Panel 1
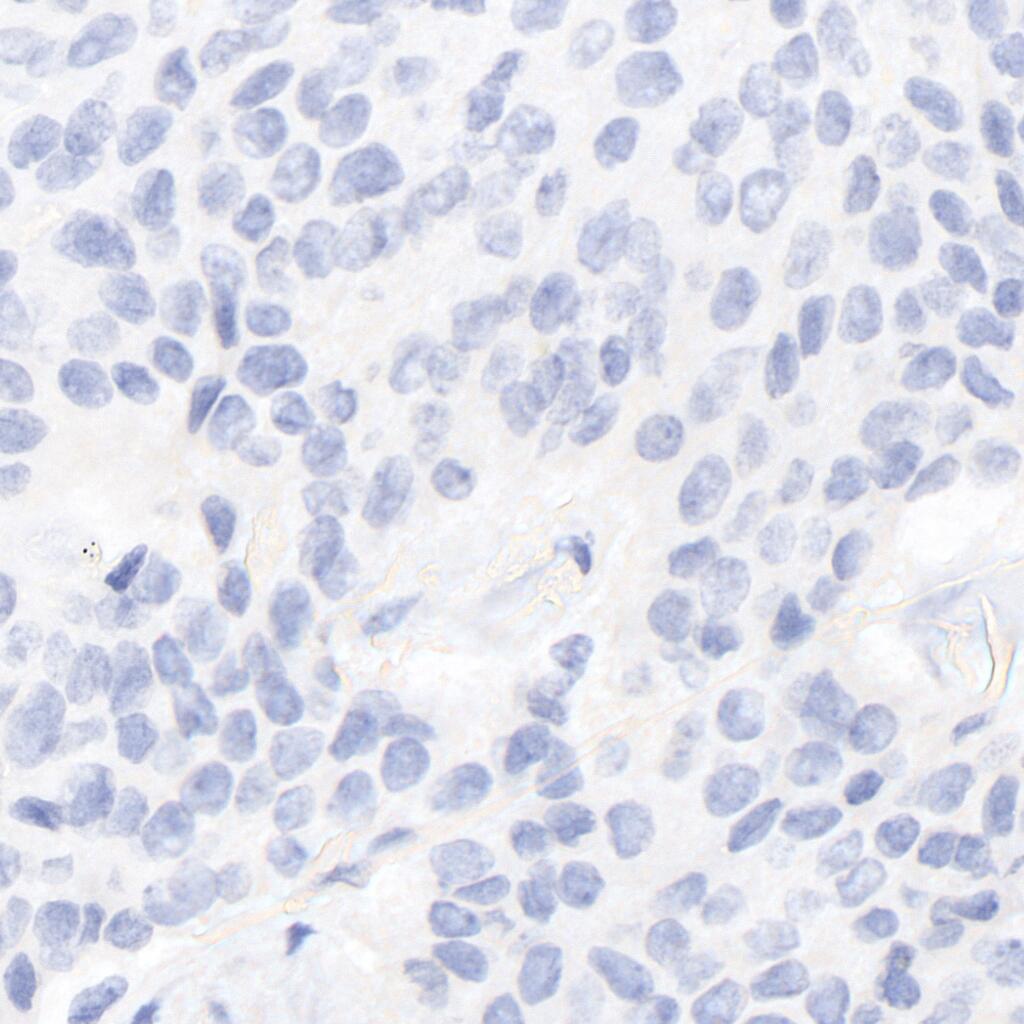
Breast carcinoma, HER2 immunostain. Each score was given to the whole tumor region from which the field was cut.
HER2 score of the region: 0, negative. A patient's HER2 score is read over the whole tumor, not one field.
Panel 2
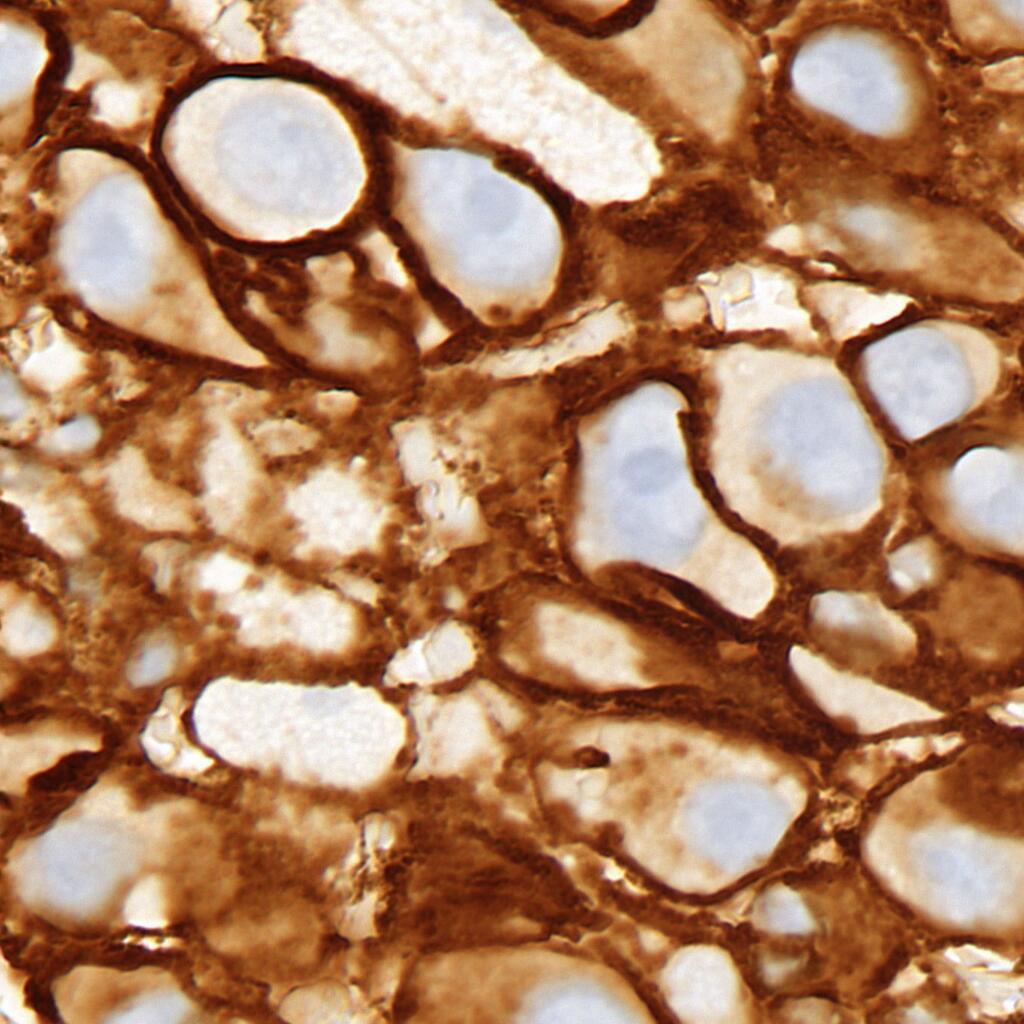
IHC score of the tumor region: 3+, positive.
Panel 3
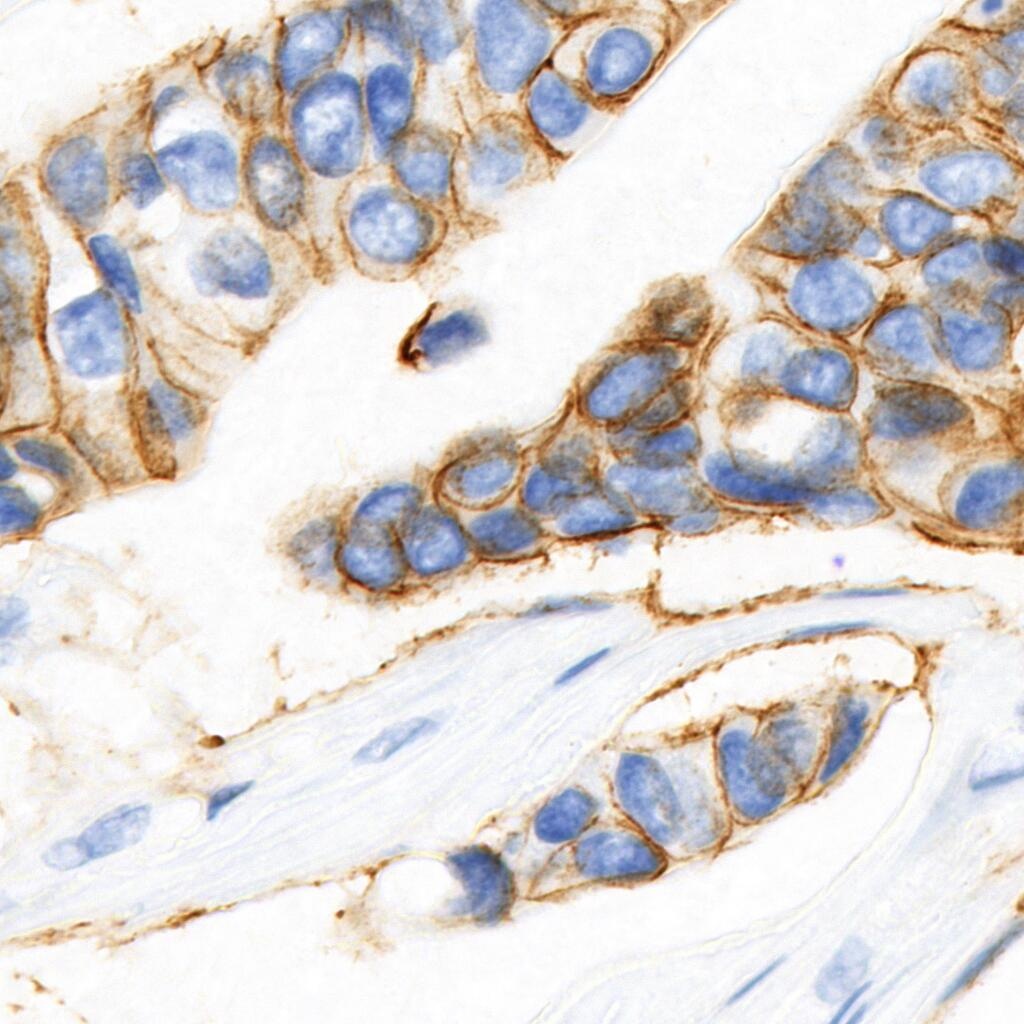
The region scores 2+, a score defined as weak to moderate complete membrane staining in more than 10% of tumor cells. The result is equivocal.